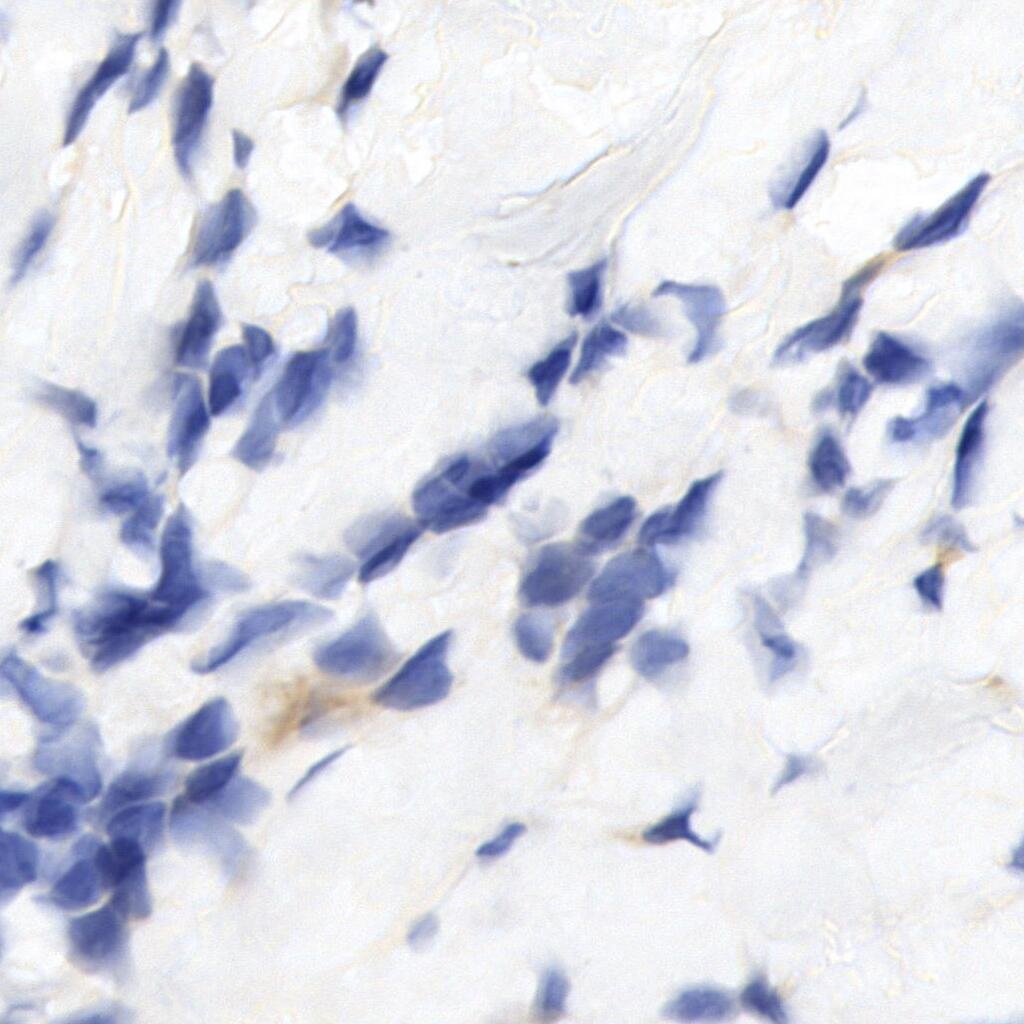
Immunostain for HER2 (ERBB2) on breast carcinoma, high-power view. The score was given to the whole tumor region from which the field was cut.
Region's HER2 IHC score: 0, negative. One field does not decide a patient's score, which is read over all tumor cells in the specimen.